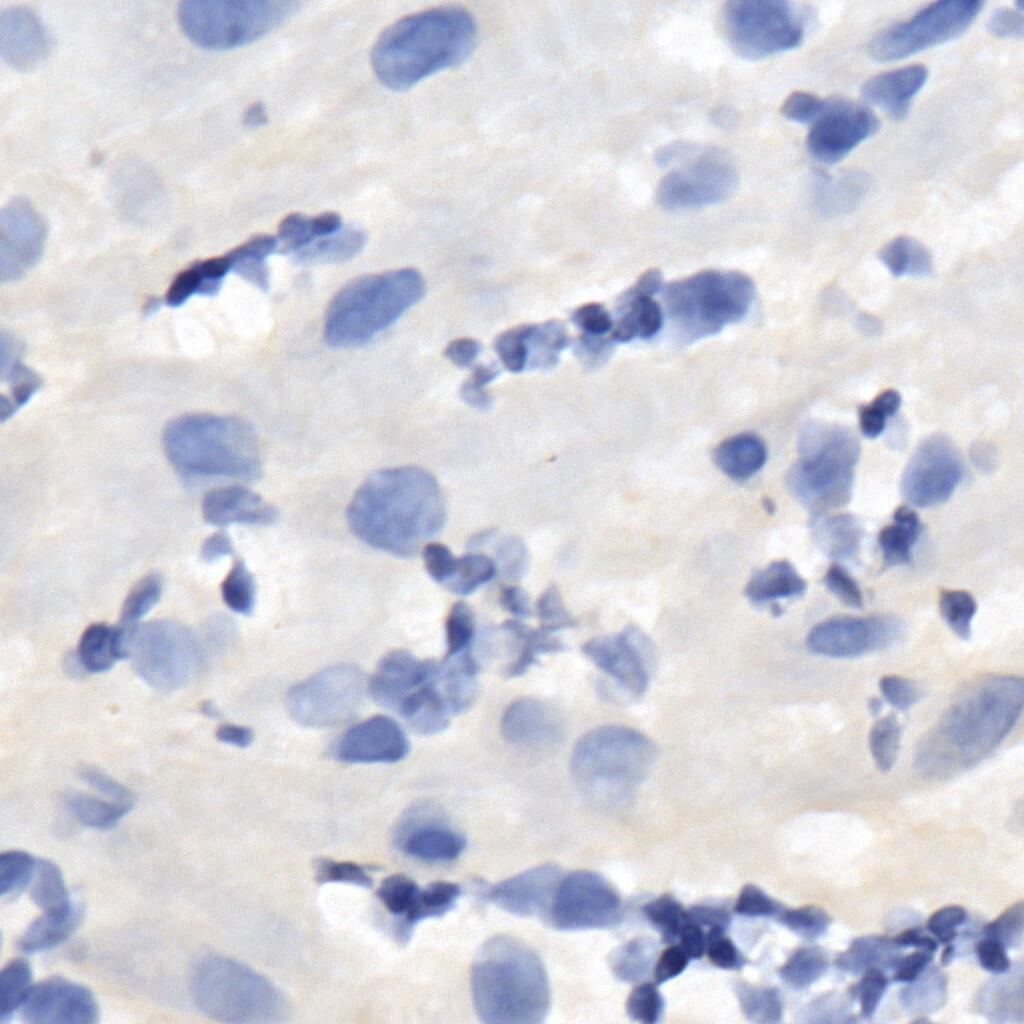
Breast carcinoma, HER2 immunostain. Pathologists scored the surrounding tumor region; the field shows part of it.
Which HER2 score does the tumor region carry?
The region is negative for HER2 by immunohistochemistry (score 0).